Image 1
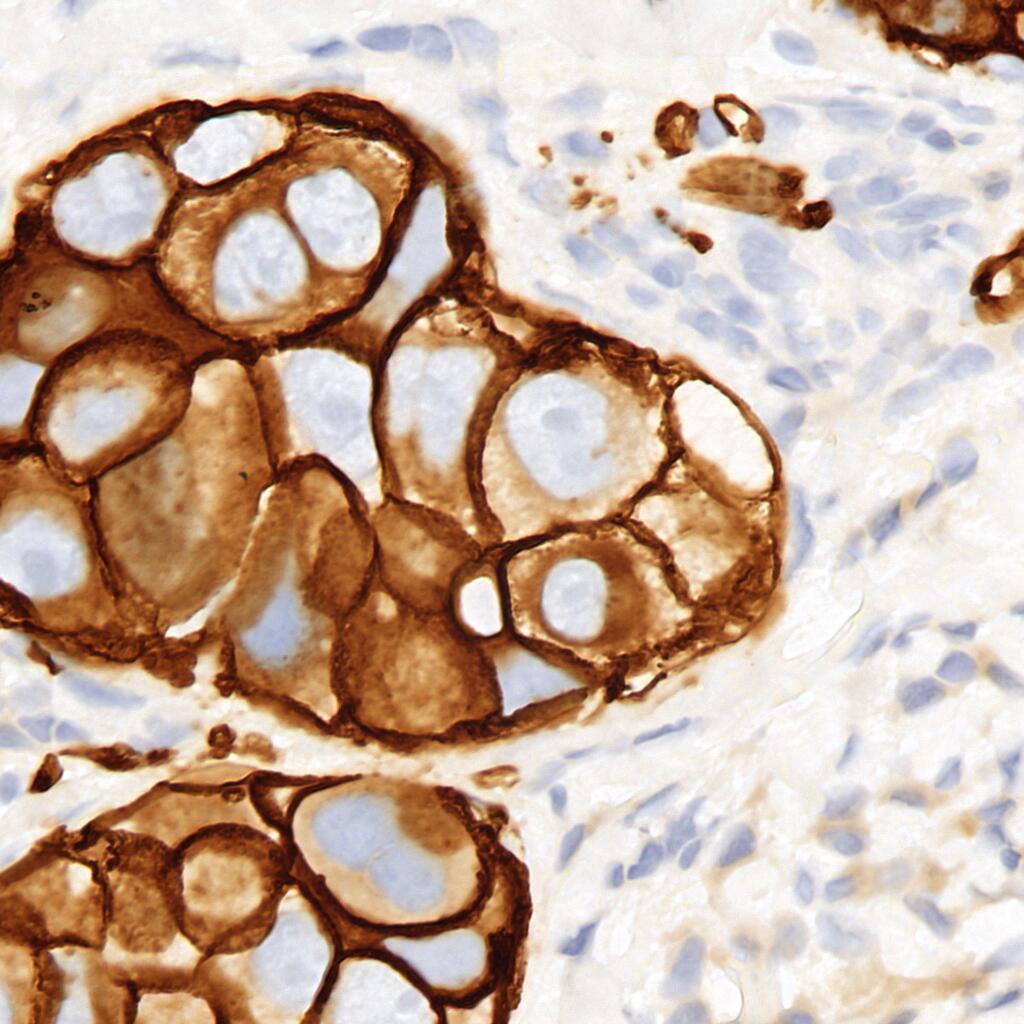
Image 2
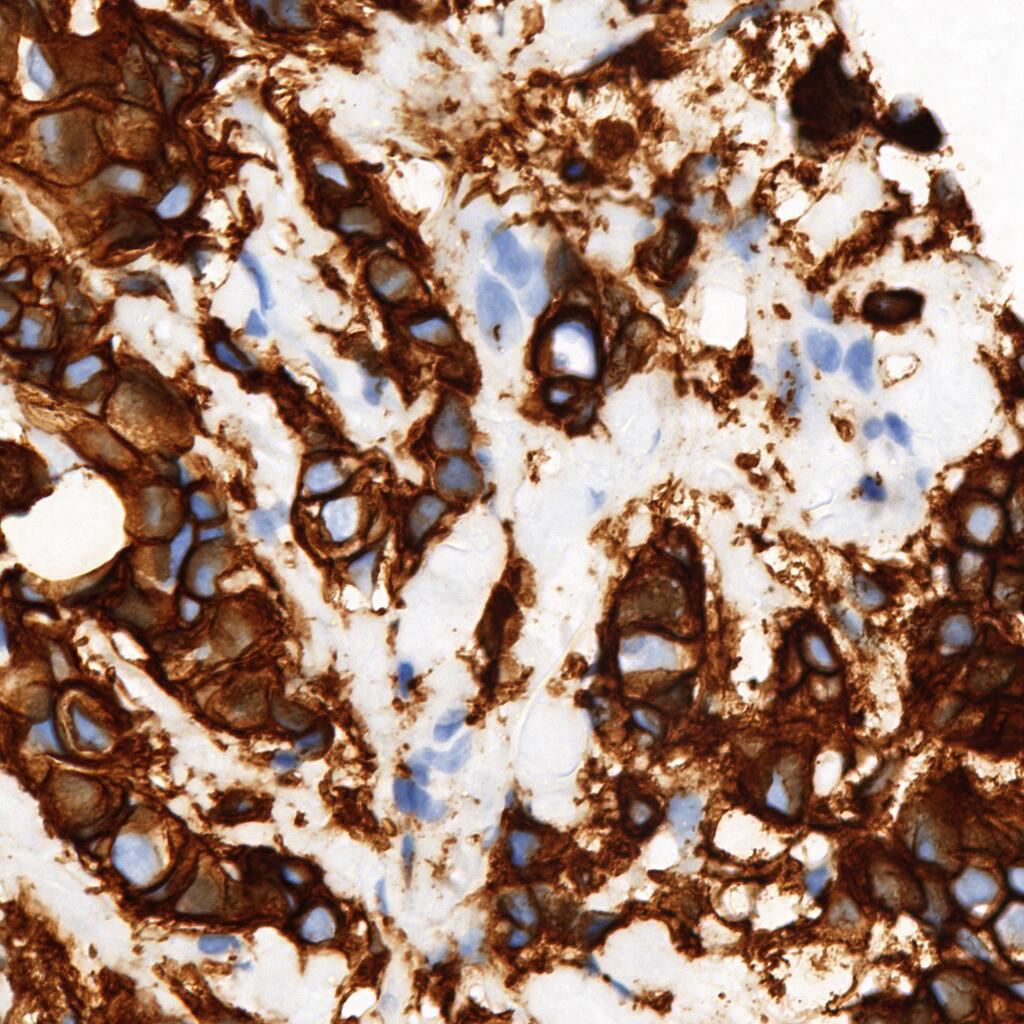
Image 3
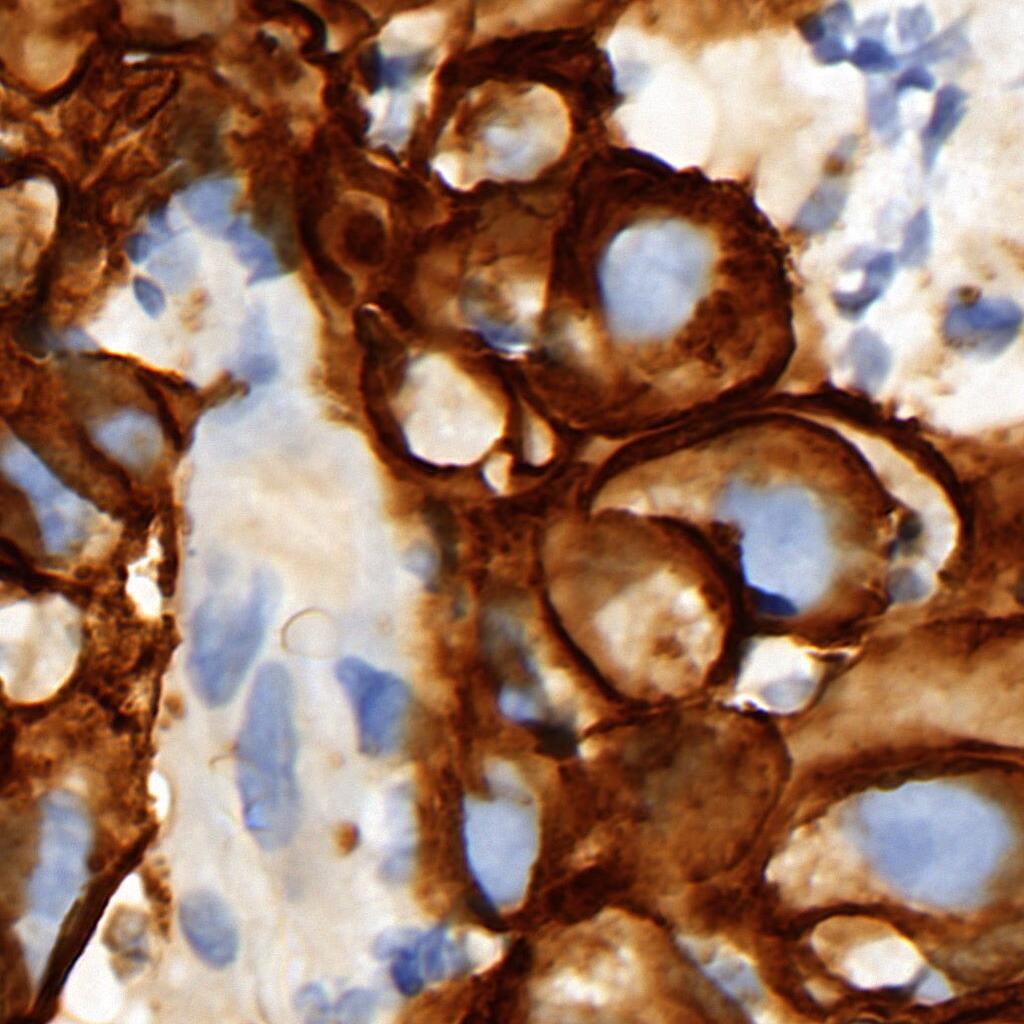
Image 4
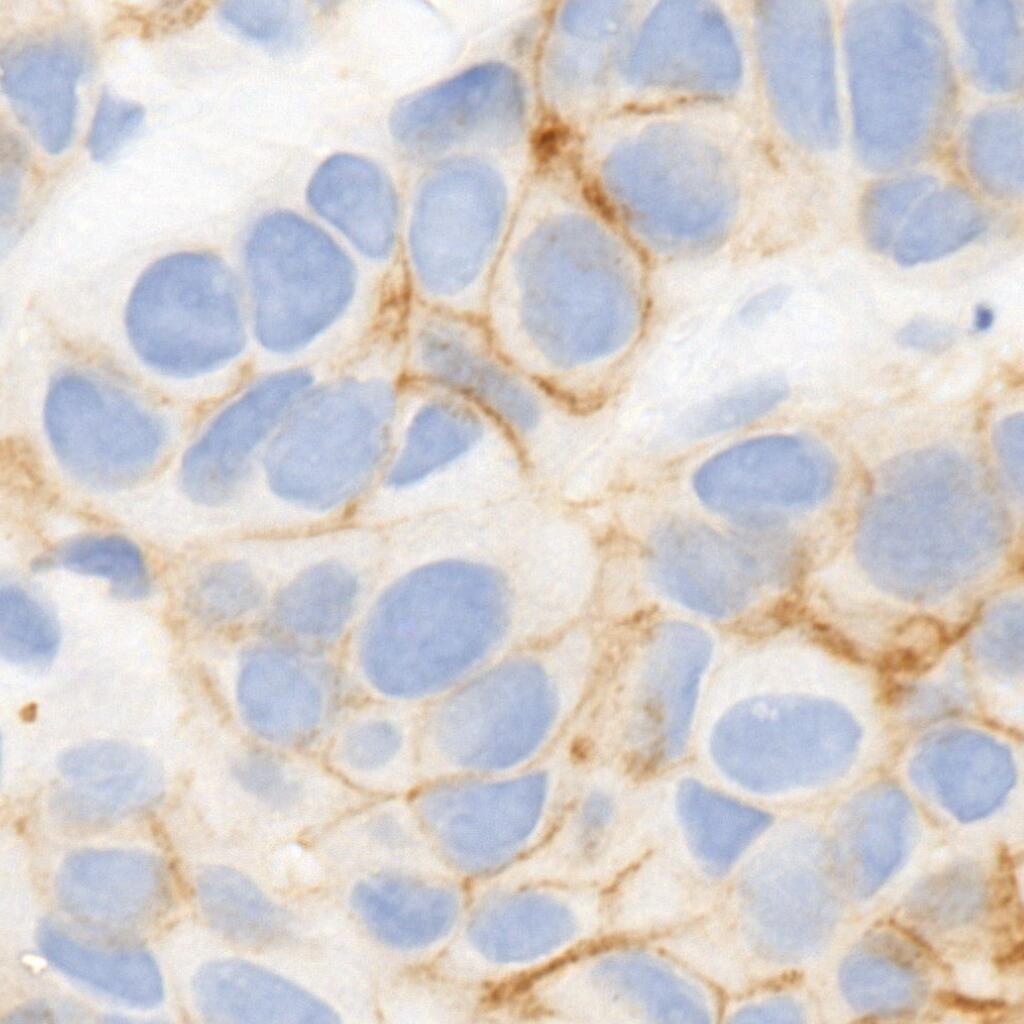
Immunostain for HER2 (ERBB2) on breast carcinoma, high-power view.
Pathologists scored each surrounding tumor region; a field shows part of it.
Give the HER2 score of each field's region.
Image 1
The region scores 3+, which is positive.
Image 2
The region scores 3+, a score defined as intense, complete circumferential membrane staining in over 10% of tumor cells. The result is positive.
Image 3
HER2 score of the region: 3+ (positive).
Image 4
The region scores 1+, which is negative.